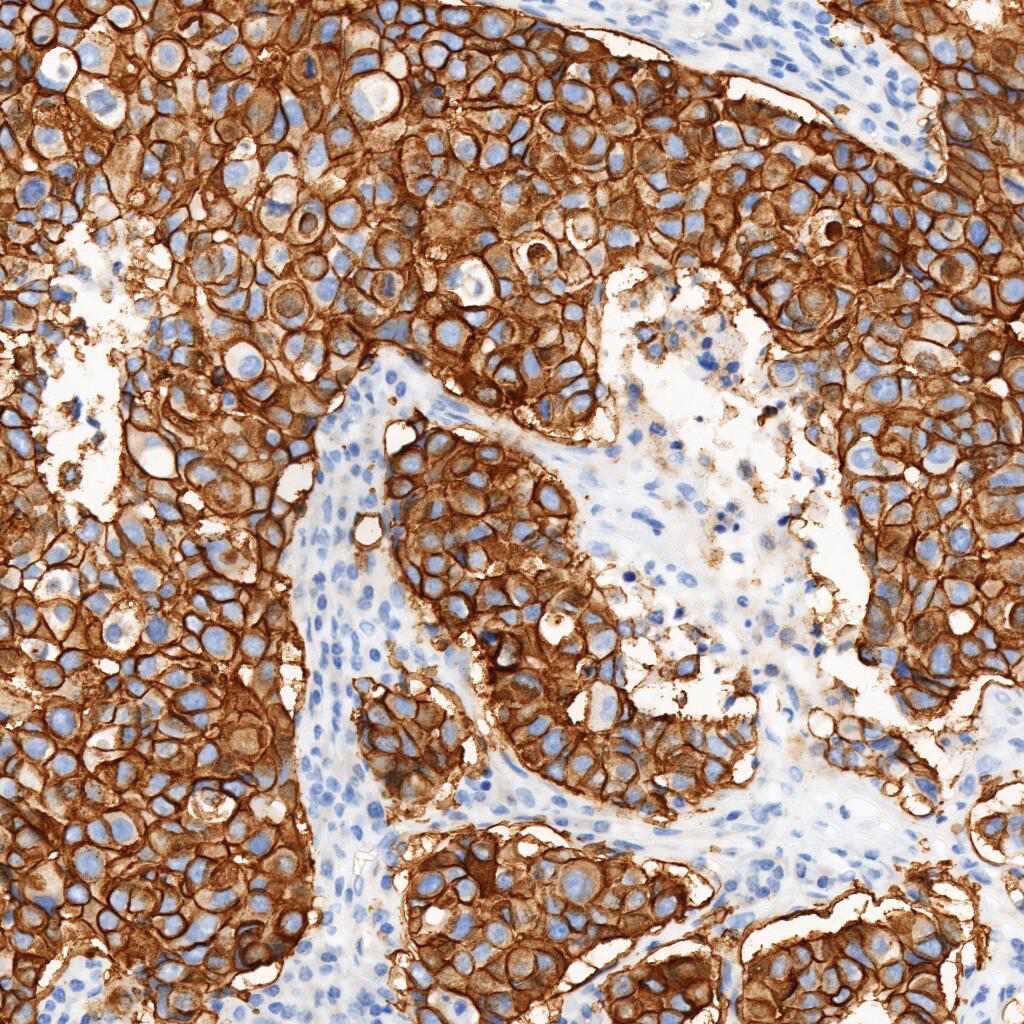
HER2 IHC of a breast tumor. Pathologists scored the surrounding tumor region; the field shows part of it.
{"region_her2_score": "3+", "interpretation": "positive"}